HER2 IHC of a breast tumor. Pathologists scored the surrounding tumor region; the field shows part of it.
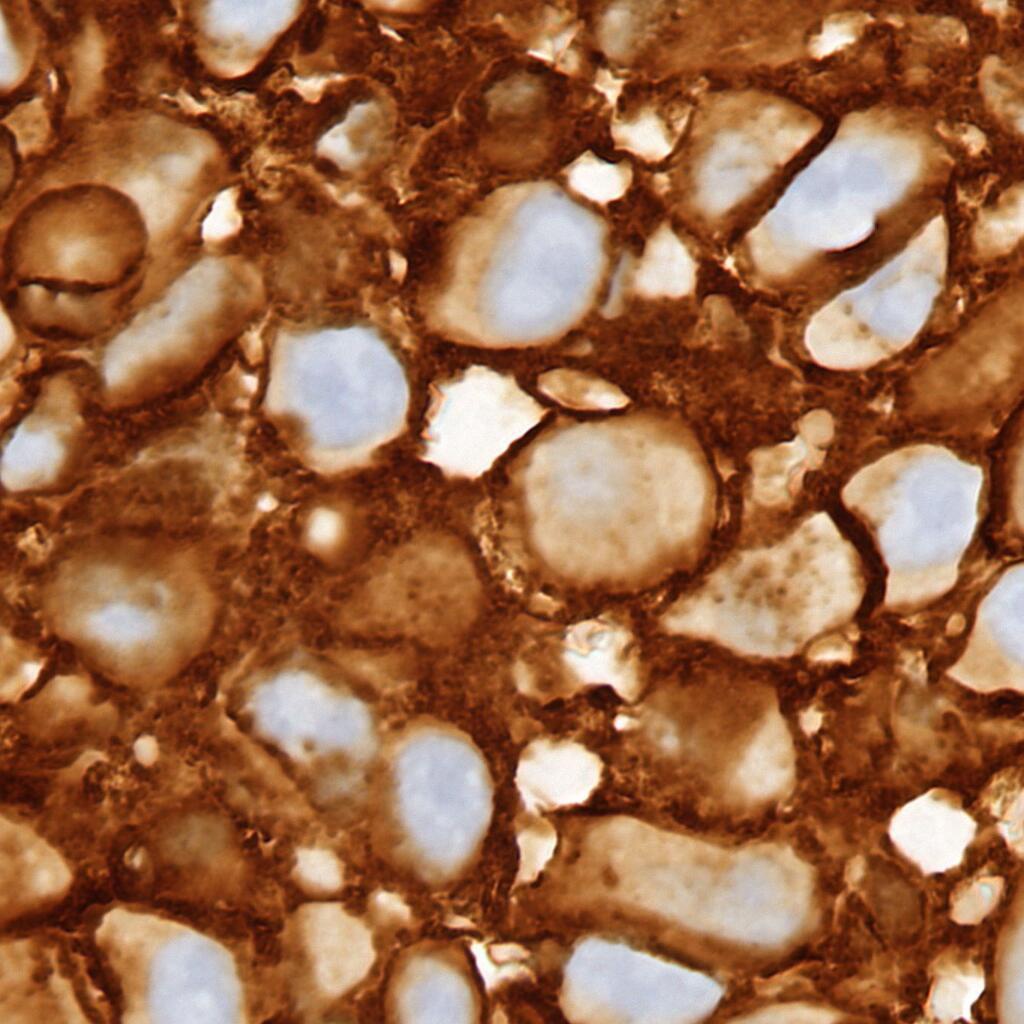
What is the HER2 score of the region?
The region scores 3+, which is positive.